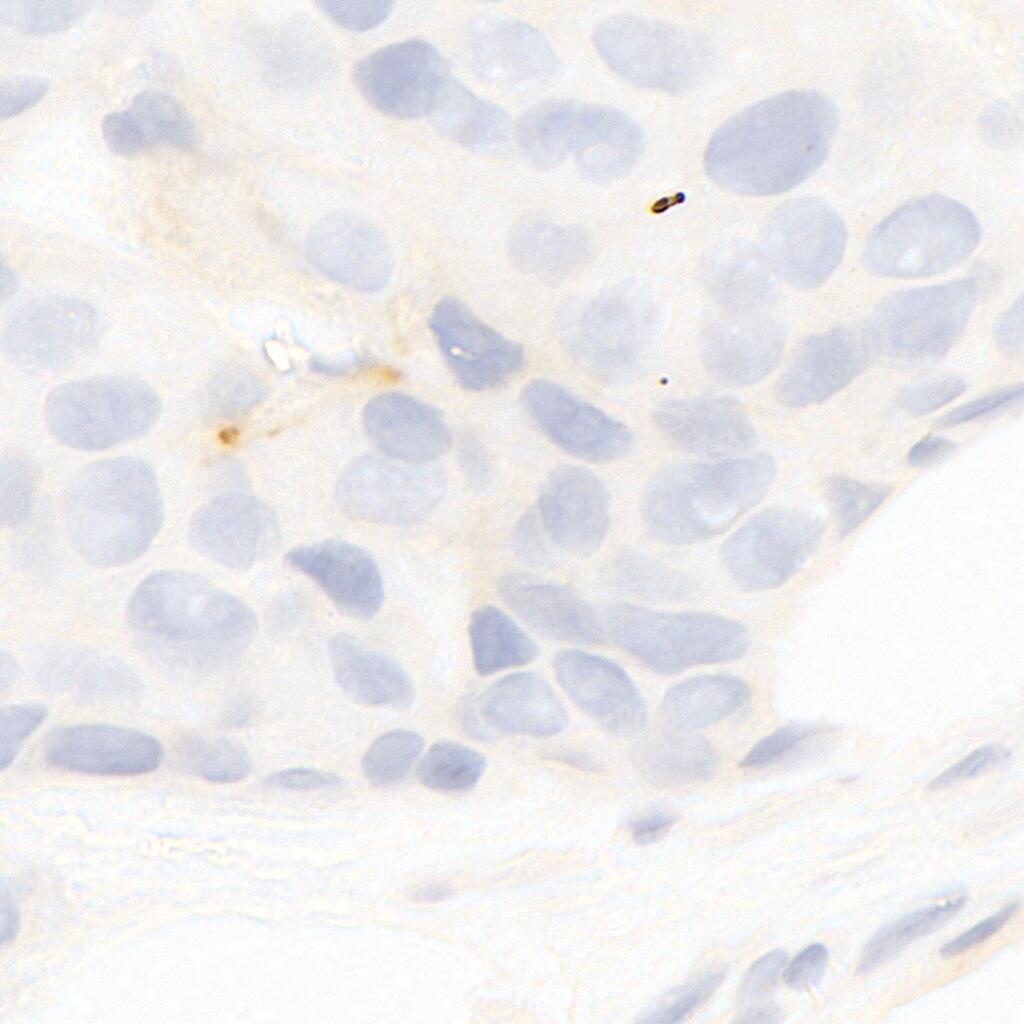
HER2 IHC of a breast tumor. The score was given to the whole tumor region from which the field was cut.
{"region_her2_ihc_score": "0", "interpretation": "negative"}